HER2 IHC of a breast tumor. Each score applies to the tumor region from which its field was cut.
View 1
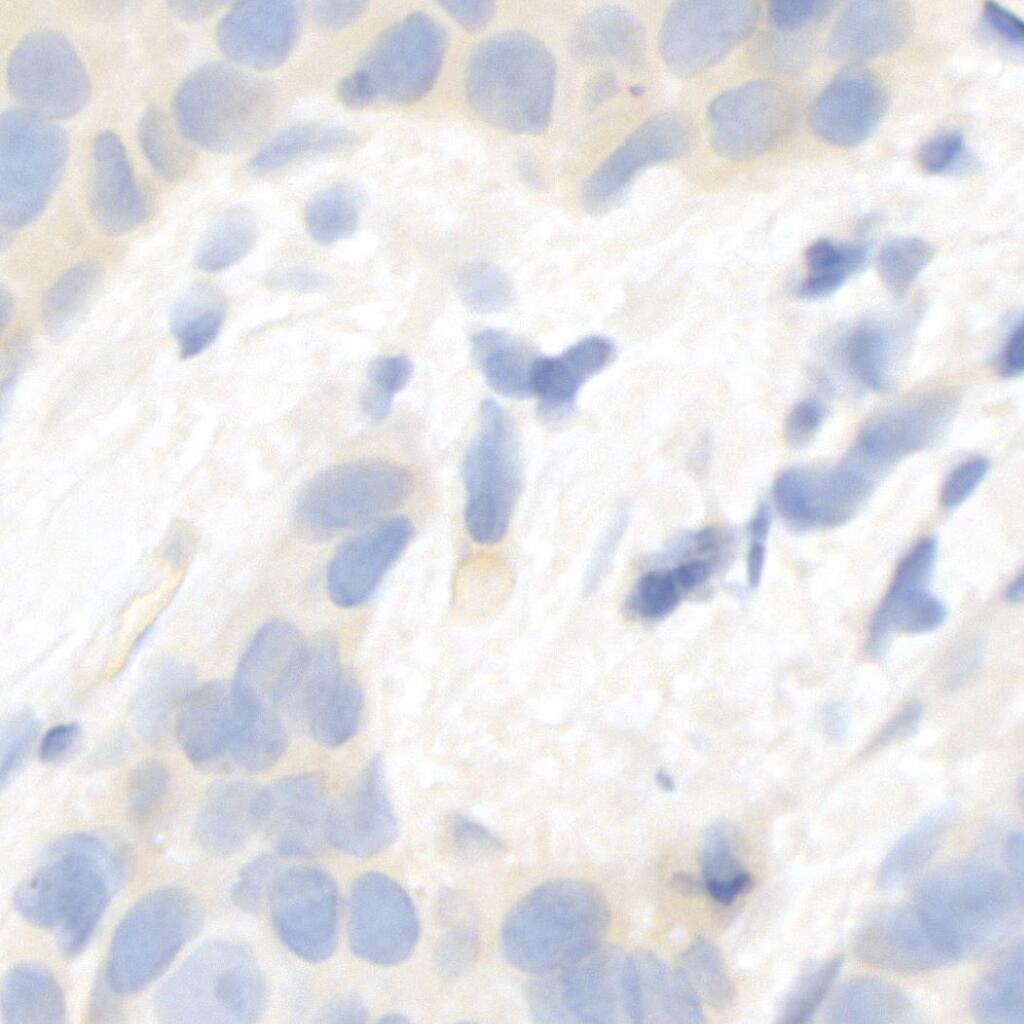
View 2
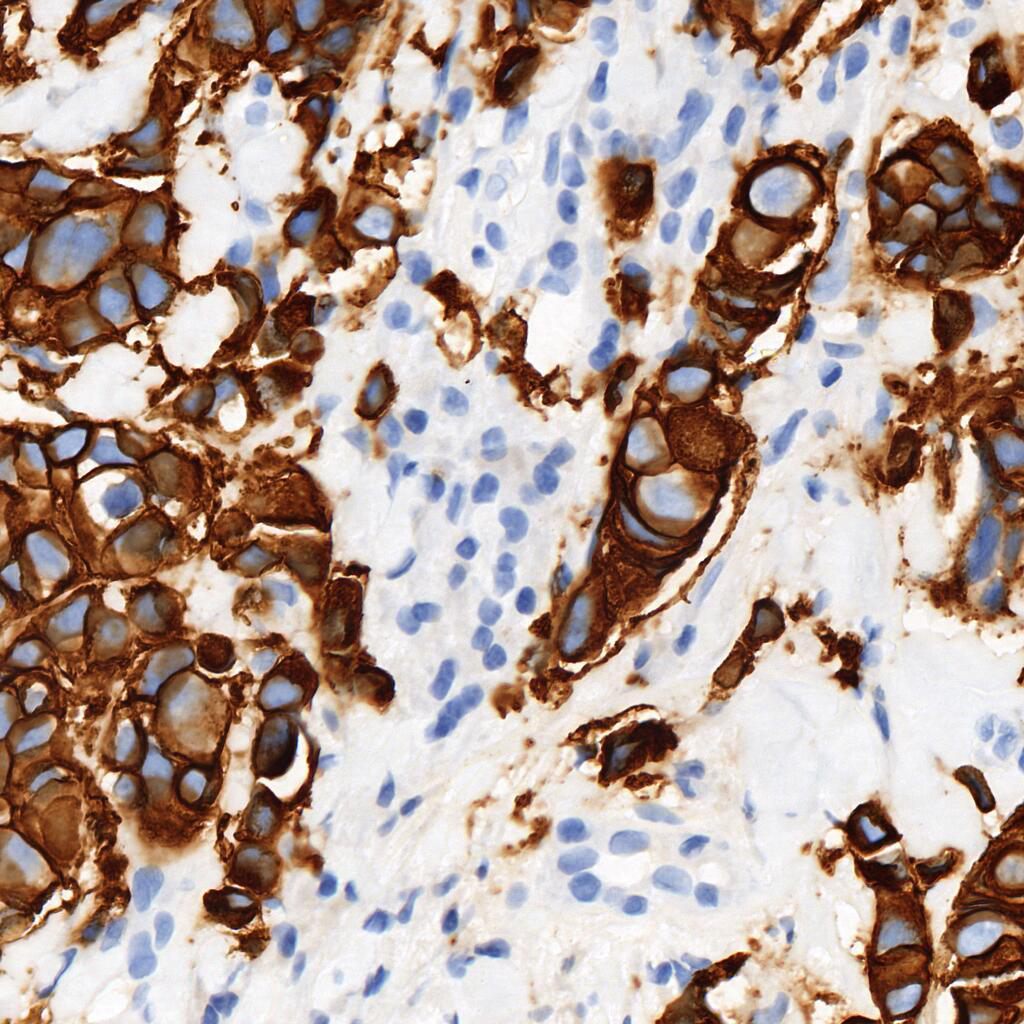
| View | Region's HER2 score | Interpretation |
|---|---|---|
| 1 | 0 | negative |
| 2 | 3+ | positive |